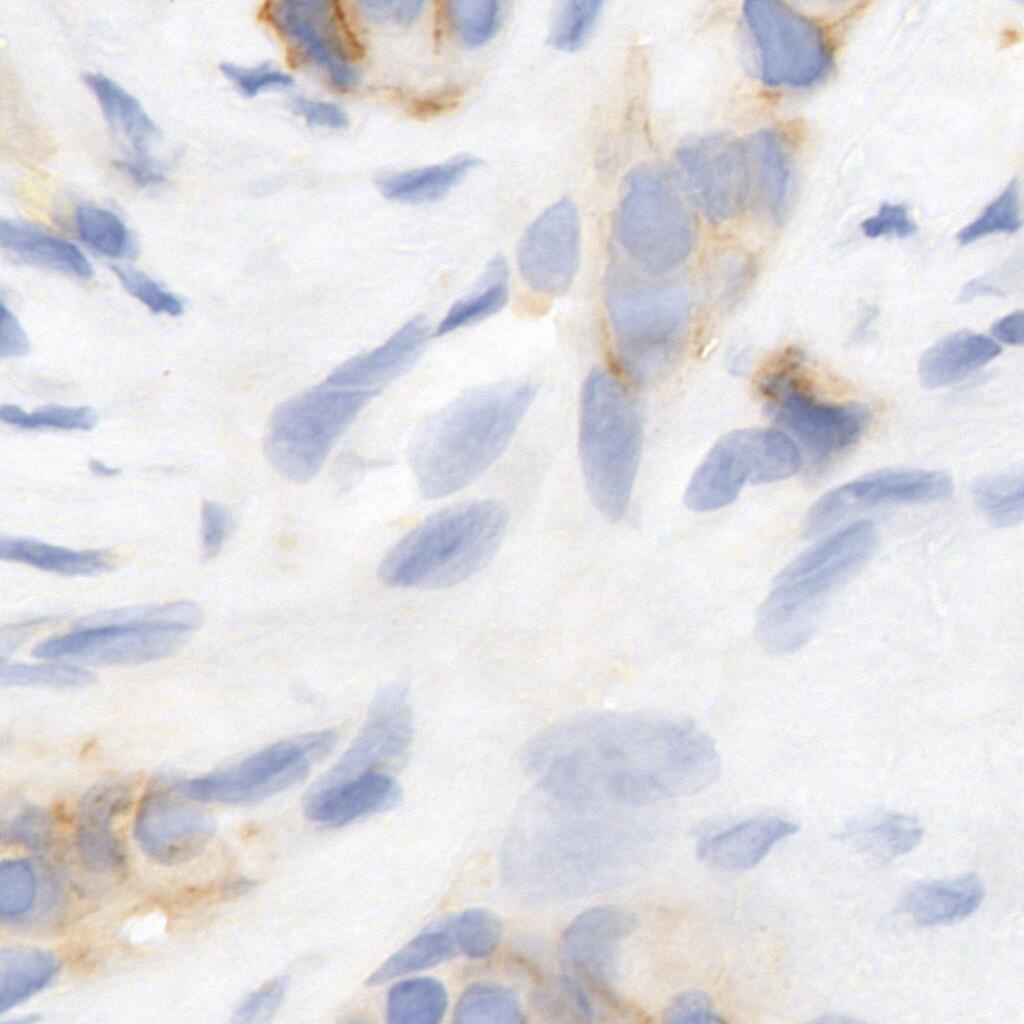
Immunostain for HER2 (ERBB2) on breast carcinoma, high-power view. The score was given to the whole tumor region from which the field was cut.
The region is negative for HER2 by immunohistochemistry (score 1+).